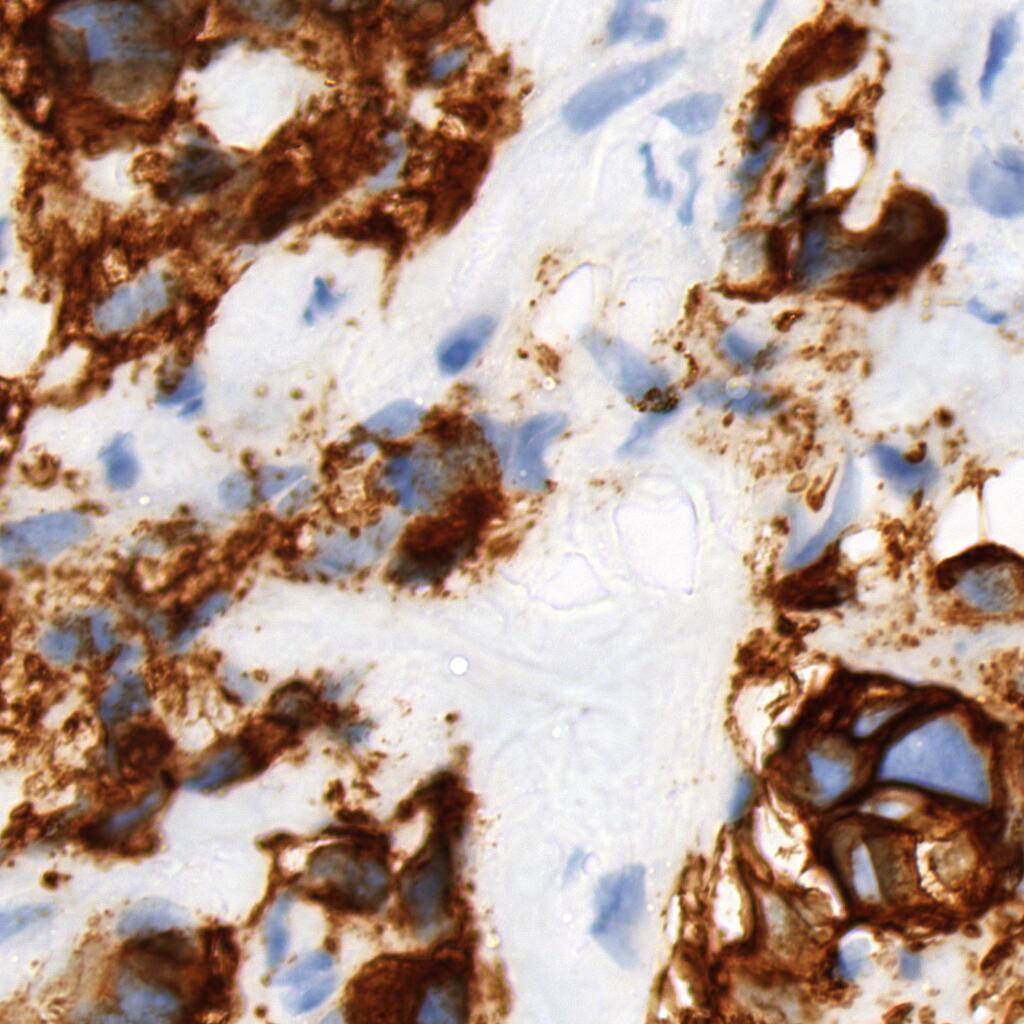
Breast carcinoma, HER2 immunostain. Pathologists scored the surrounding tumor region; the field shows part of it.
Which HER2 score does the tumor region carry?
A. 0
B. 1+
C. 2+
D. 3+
D. 3+